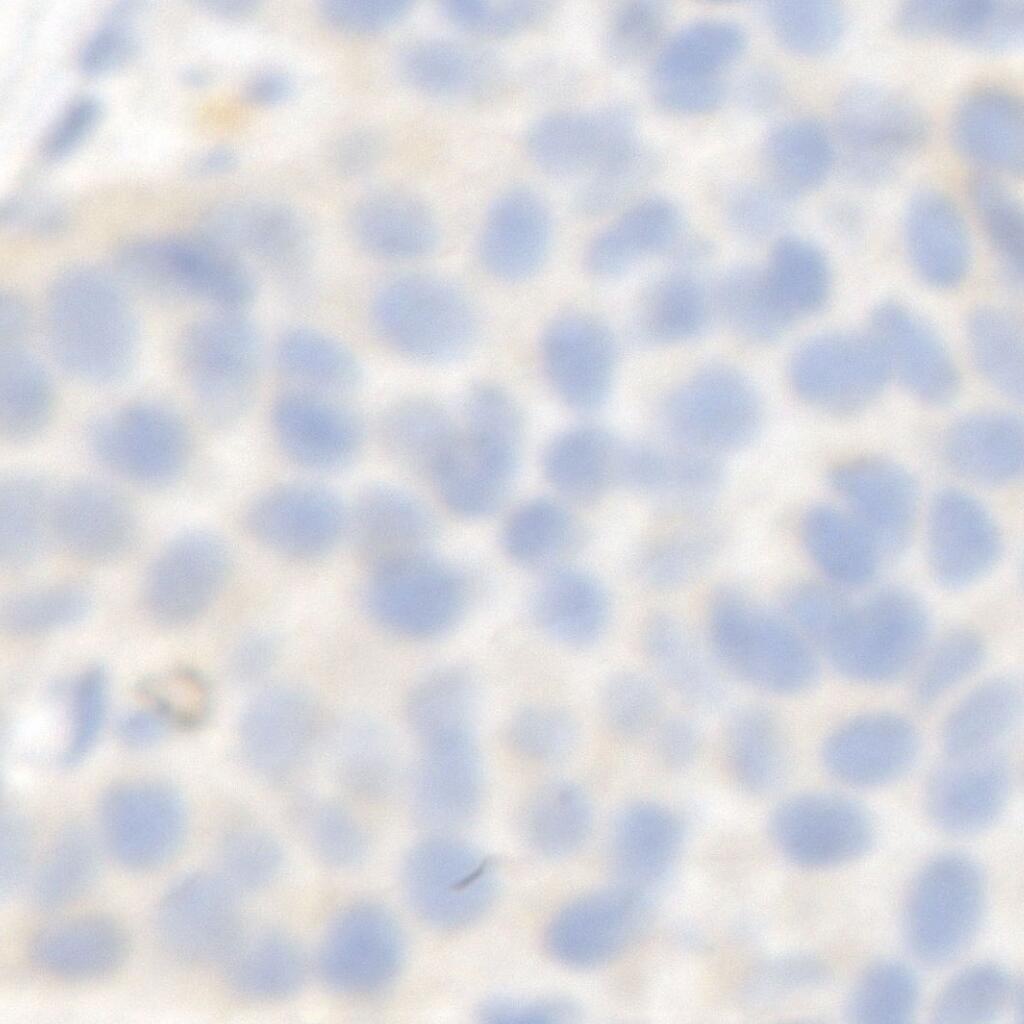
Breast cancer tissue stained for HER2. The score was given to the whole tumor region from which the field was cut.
HER2 score of the region: 0
Interpretation: negative